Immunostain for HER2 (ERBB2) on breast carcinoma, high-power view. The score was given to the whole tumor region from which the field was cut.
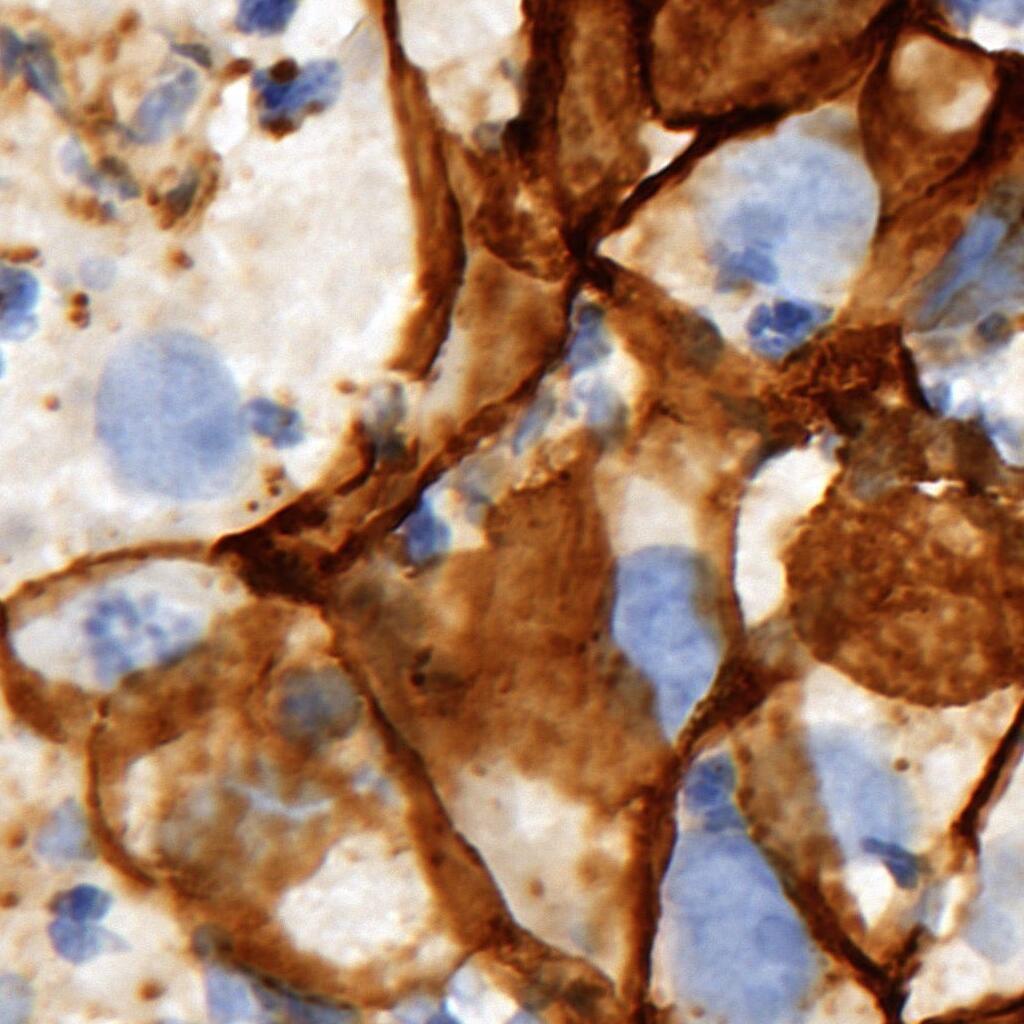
HER2 score of the region: 3+ (positive).